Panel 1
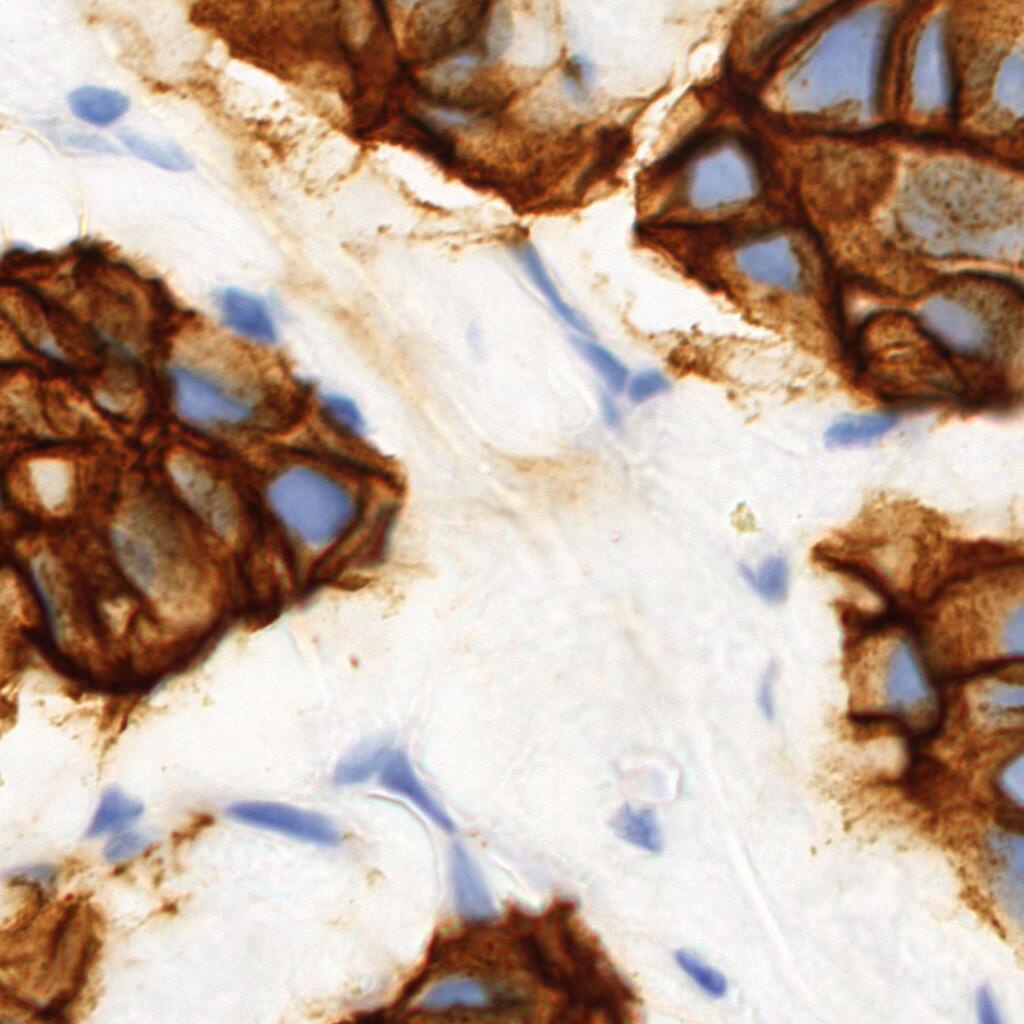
HER2 immunohistochemistry of breast cancer at high magnification.
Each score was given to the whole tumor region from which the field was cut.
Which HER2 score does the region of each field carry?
The region scores 3+, a score defined as strong, complete circumferential membrane staining in more than 10% of tumor cells. The result is positive.
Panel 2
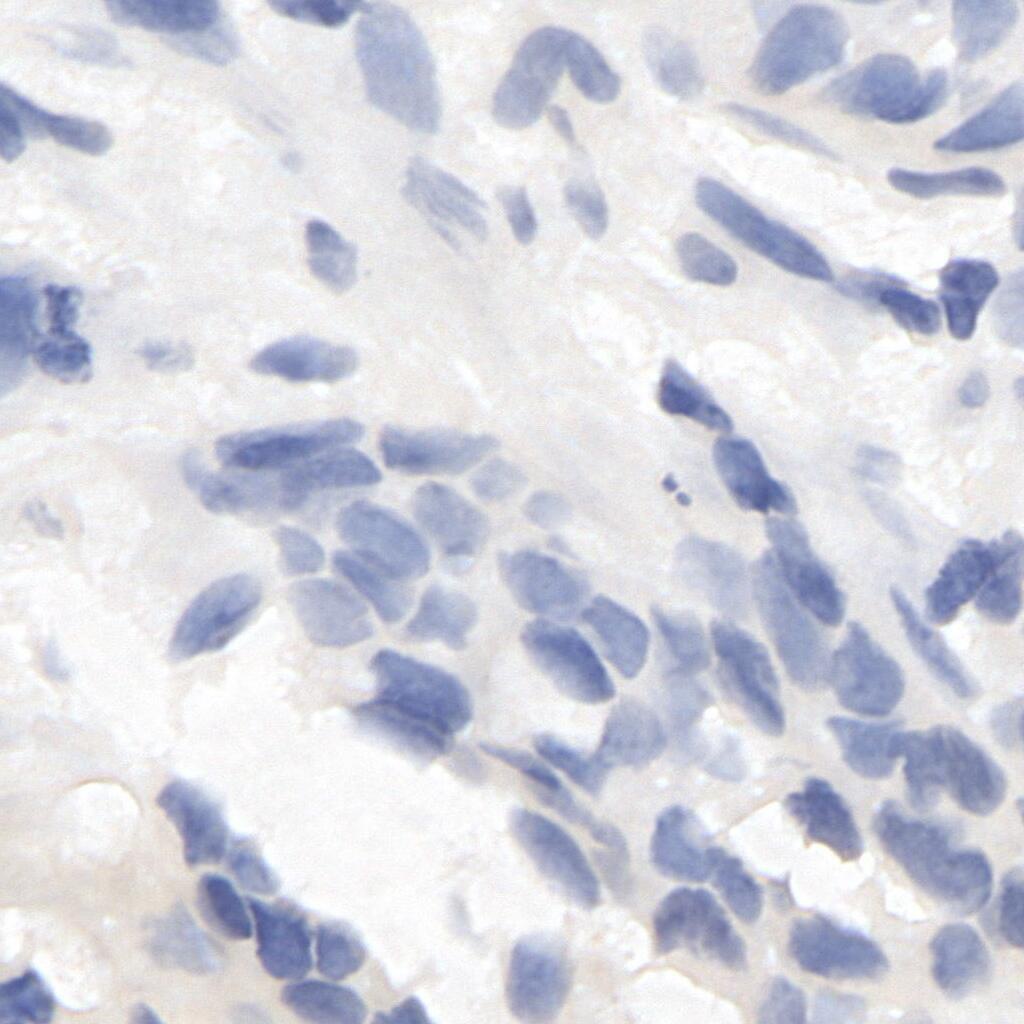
HER2 score of the region: 0 (negative).
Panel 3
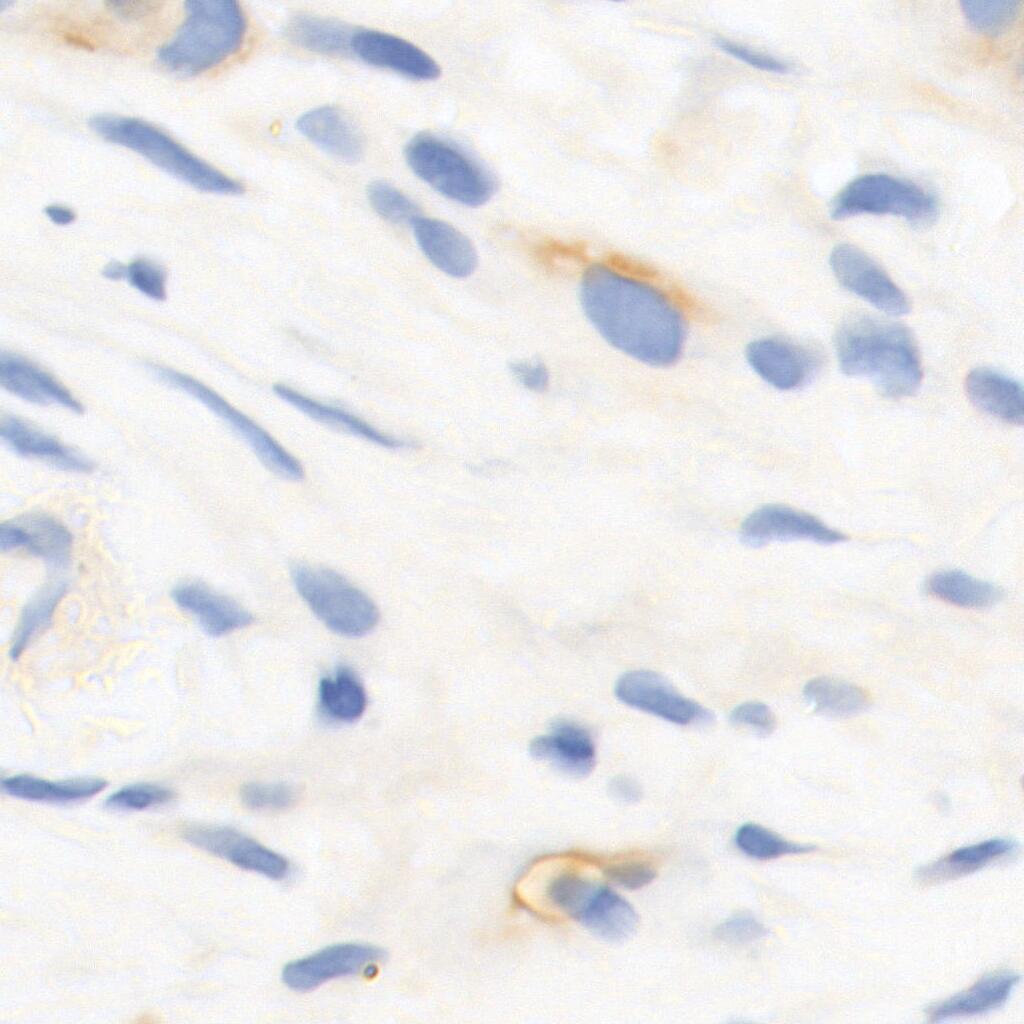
The region is negative for HER2 by immunohistochemistry (score 1+).